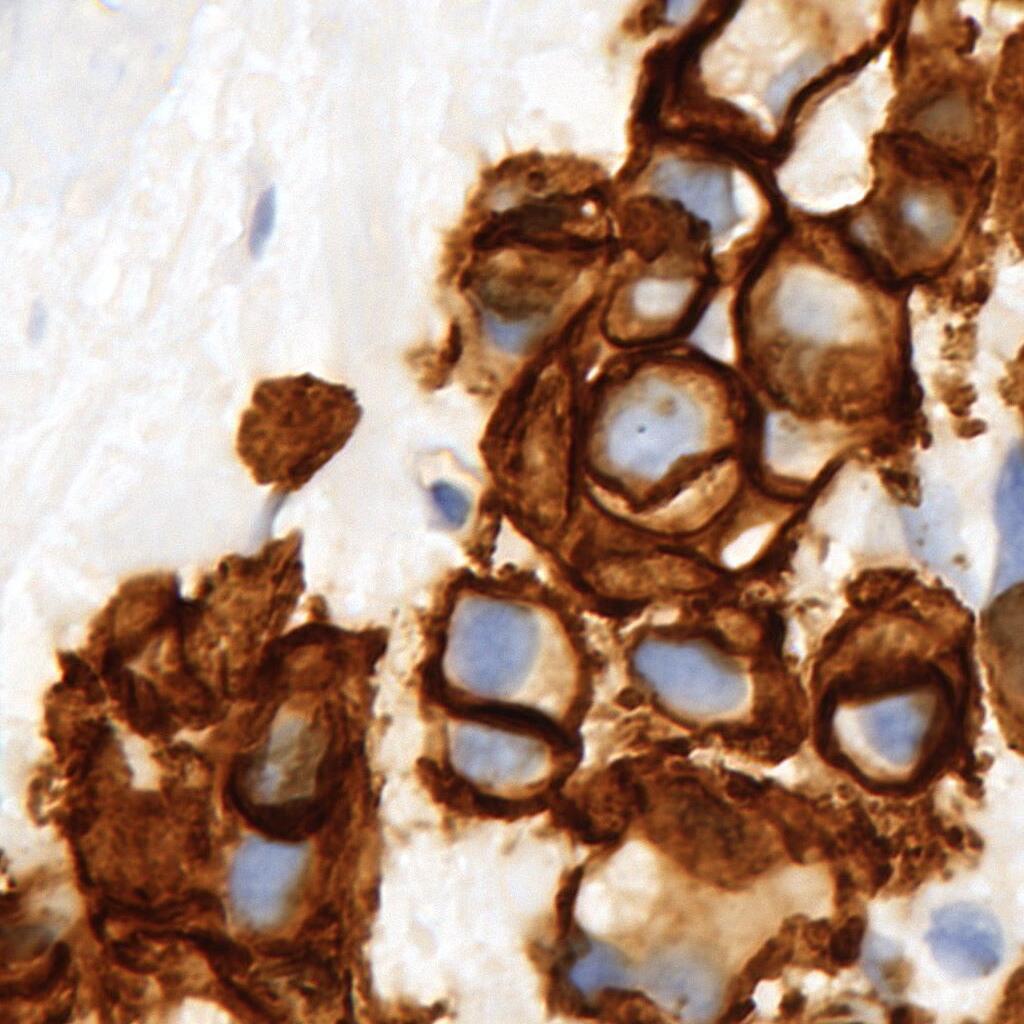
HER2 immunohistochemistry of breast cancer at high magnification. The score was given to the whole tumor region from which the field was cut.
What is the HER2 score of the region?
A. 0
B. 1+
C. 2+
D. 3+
D. 3+